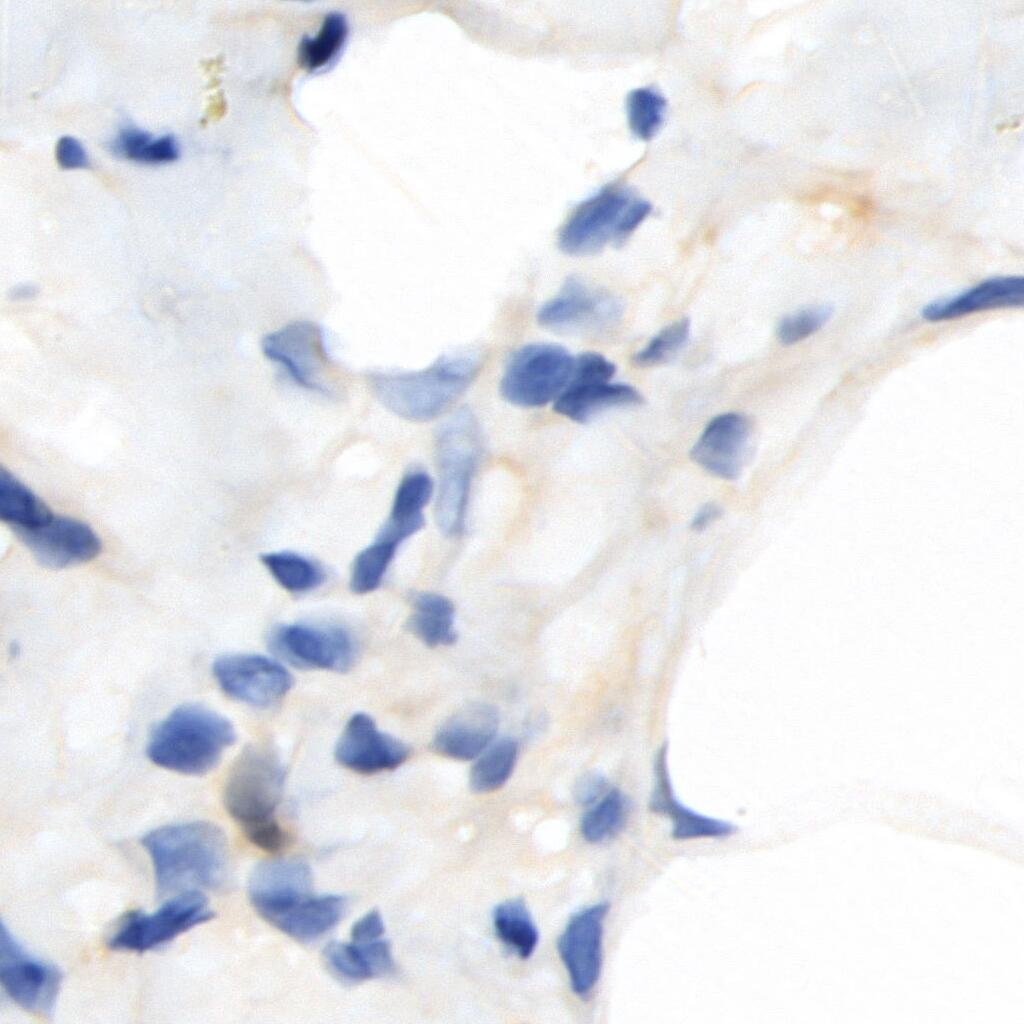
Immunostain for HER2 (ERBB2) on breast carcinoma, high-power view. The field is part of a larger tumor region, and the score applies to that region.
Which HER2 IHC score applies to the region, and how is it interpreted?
IHC score of the tumor region: 0 (negative). A patient's HER2 score is read over the whole tumor, not one field.